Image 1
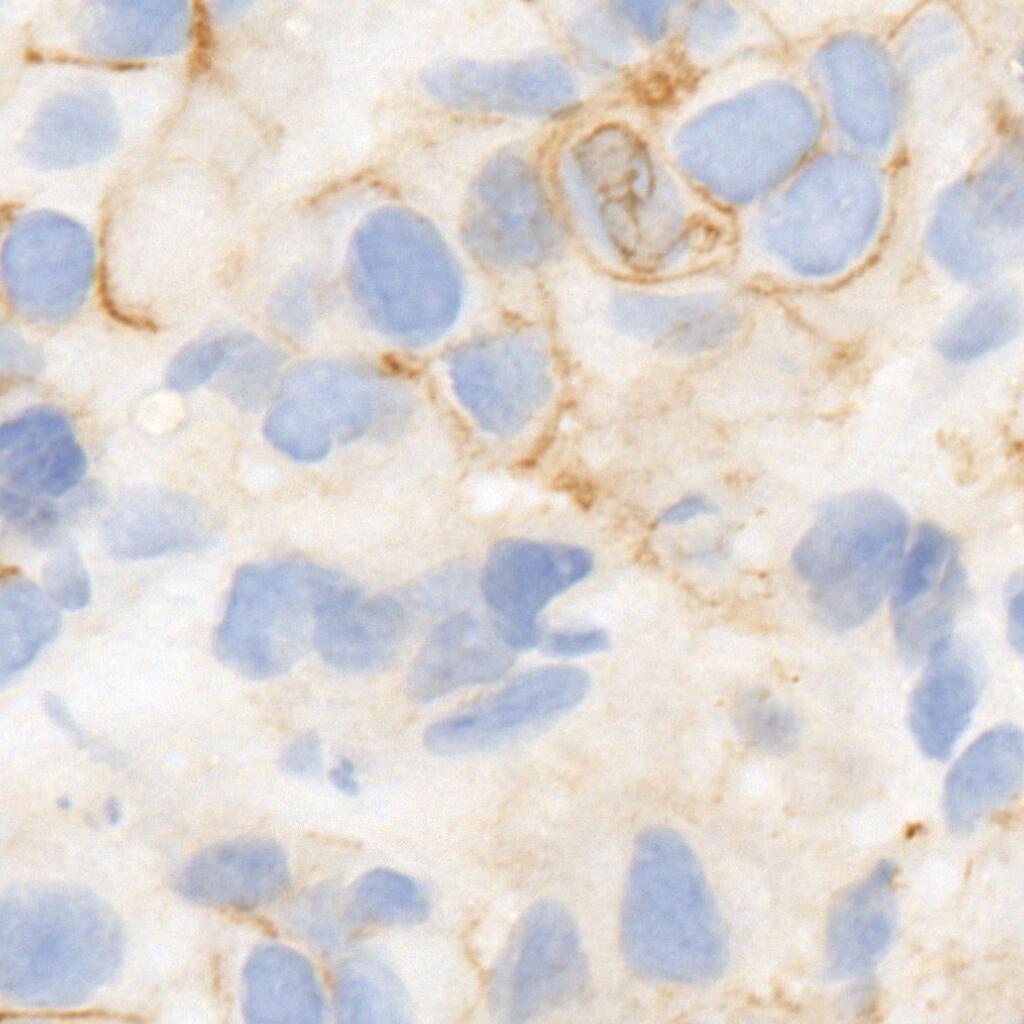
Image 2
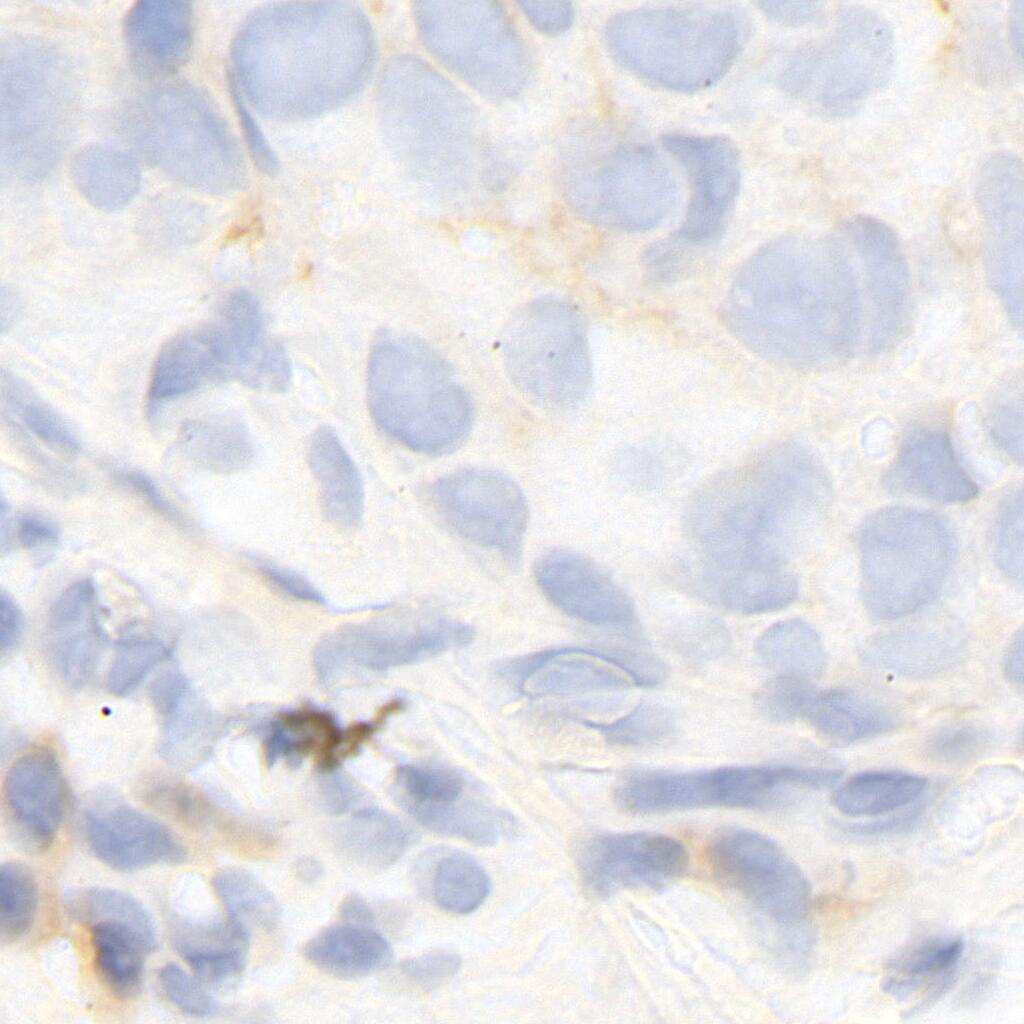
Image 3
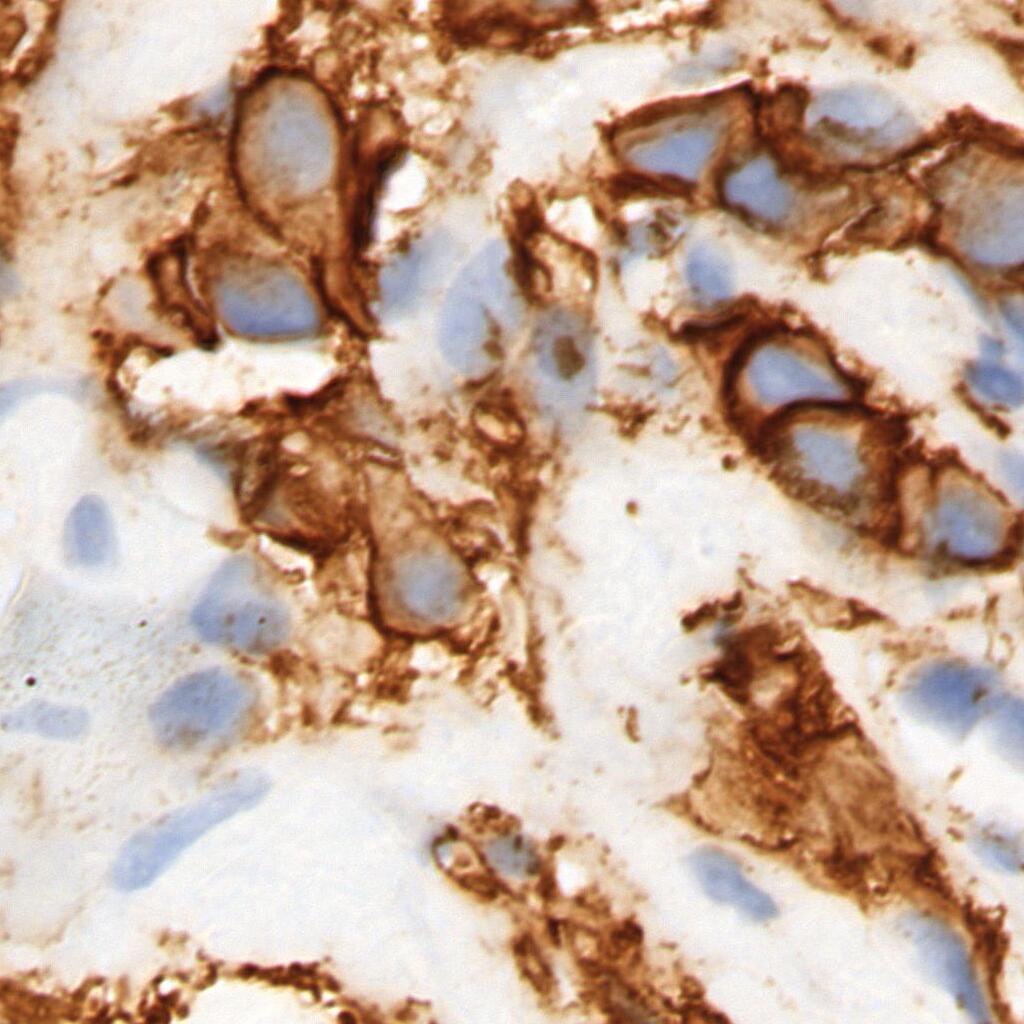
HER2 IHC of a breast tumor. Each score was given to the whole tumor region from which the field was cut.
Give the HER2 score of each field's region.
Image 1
The region is negative for HER2 by immunohistochemistry (score 1+).
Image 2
The region is negative for HER2 by immunohistochemistry (score 0).
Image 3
IHC score of the tumor region: 3+ (positive).